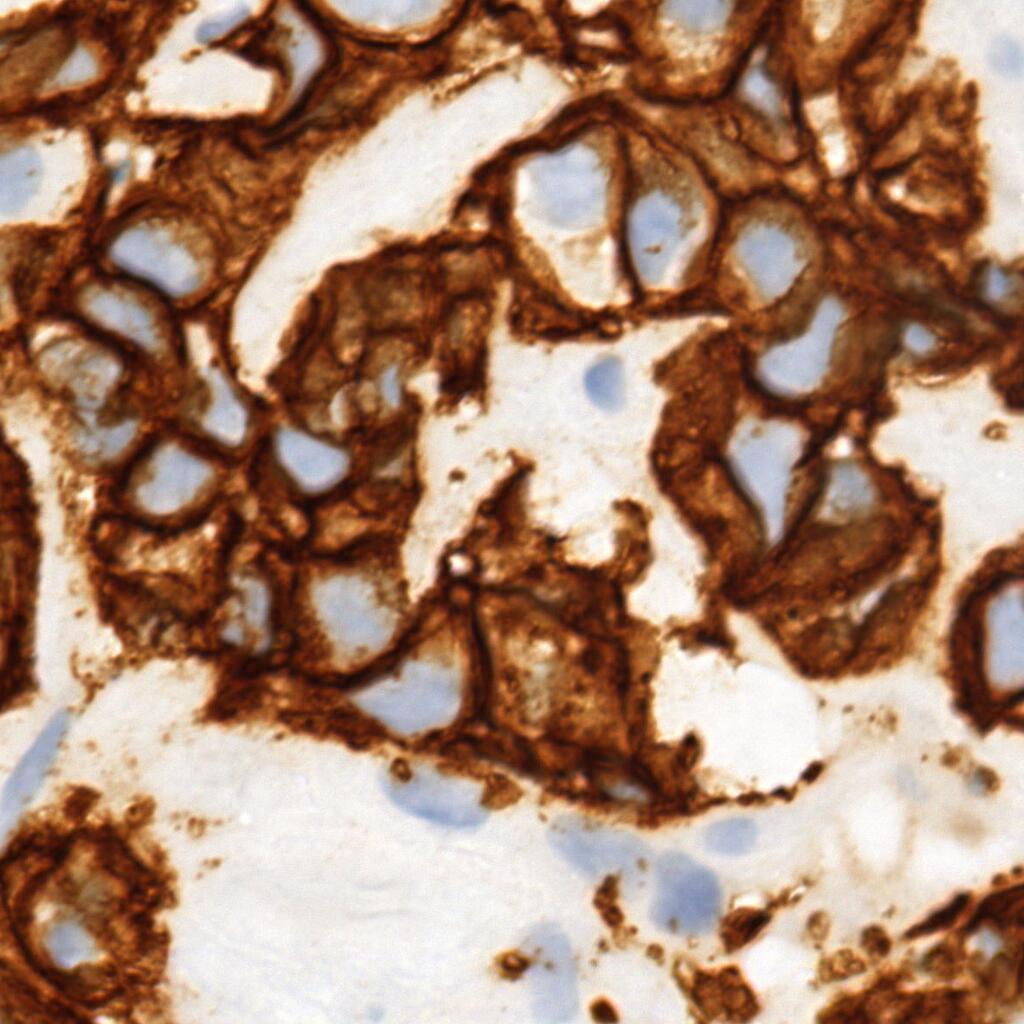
HER2 IHC of a breast tumor.
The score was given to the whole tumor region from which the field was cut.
IHC score of the tumor region: 3+
Interpretation: positive